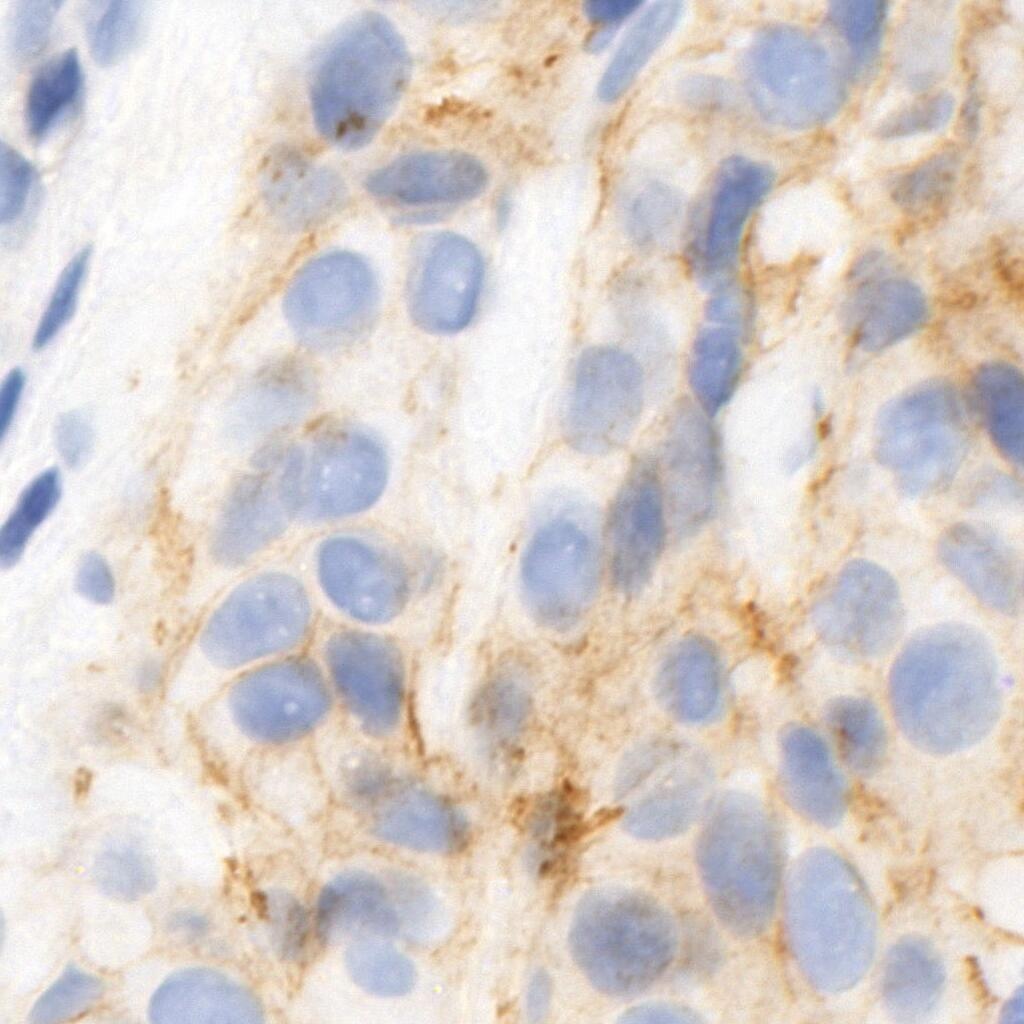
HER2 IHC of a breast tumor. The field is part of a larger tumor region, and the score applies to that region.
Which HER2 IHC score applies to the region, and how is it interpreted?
The region is equivocal for HER2 by immunohistochemistry (score 2+). One field does not decide a patient's score, which is read over all tumor cells in the specimen.